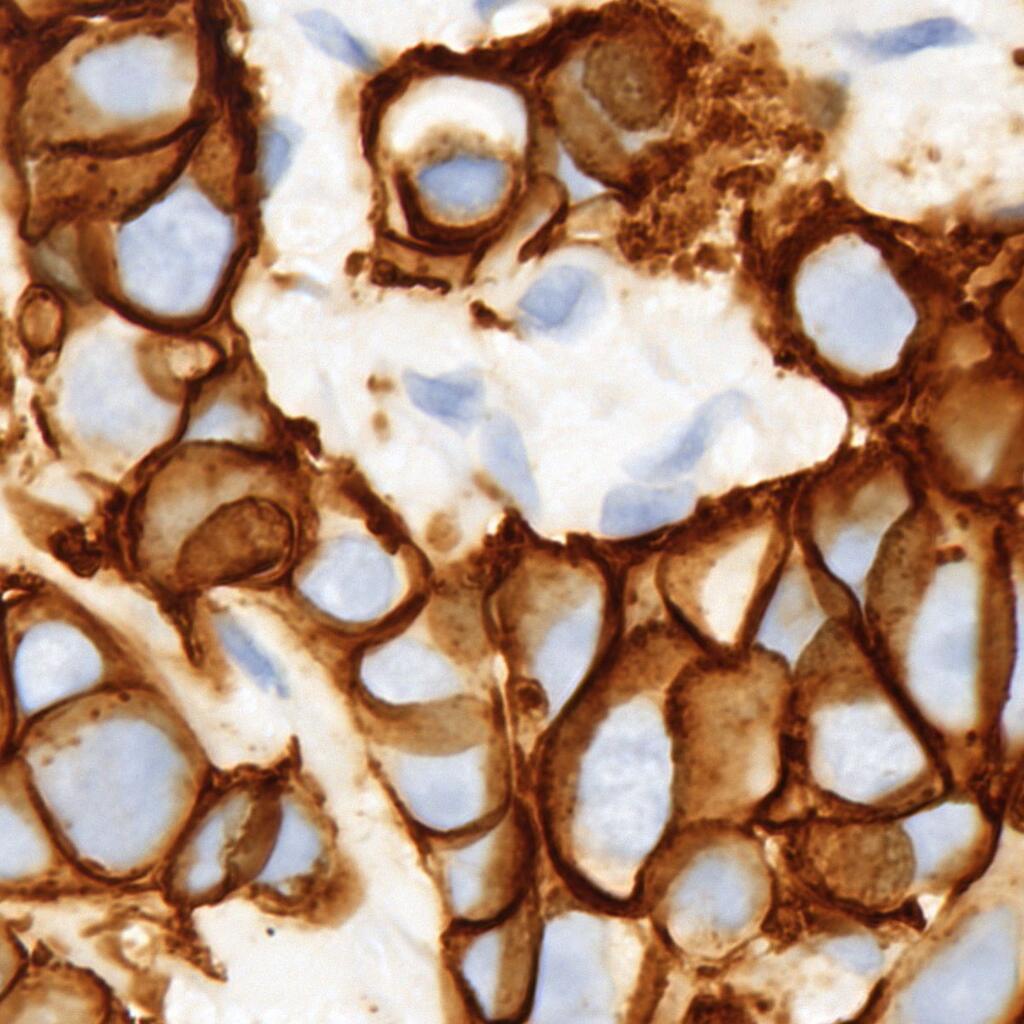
HER2 IHC of a breast tumor.
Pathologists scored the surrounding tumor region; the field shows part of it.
The region is positive for HER2 by immunohistochemistry (score 3+). A patient's HER2 score is read over the whole tumor, not one field.